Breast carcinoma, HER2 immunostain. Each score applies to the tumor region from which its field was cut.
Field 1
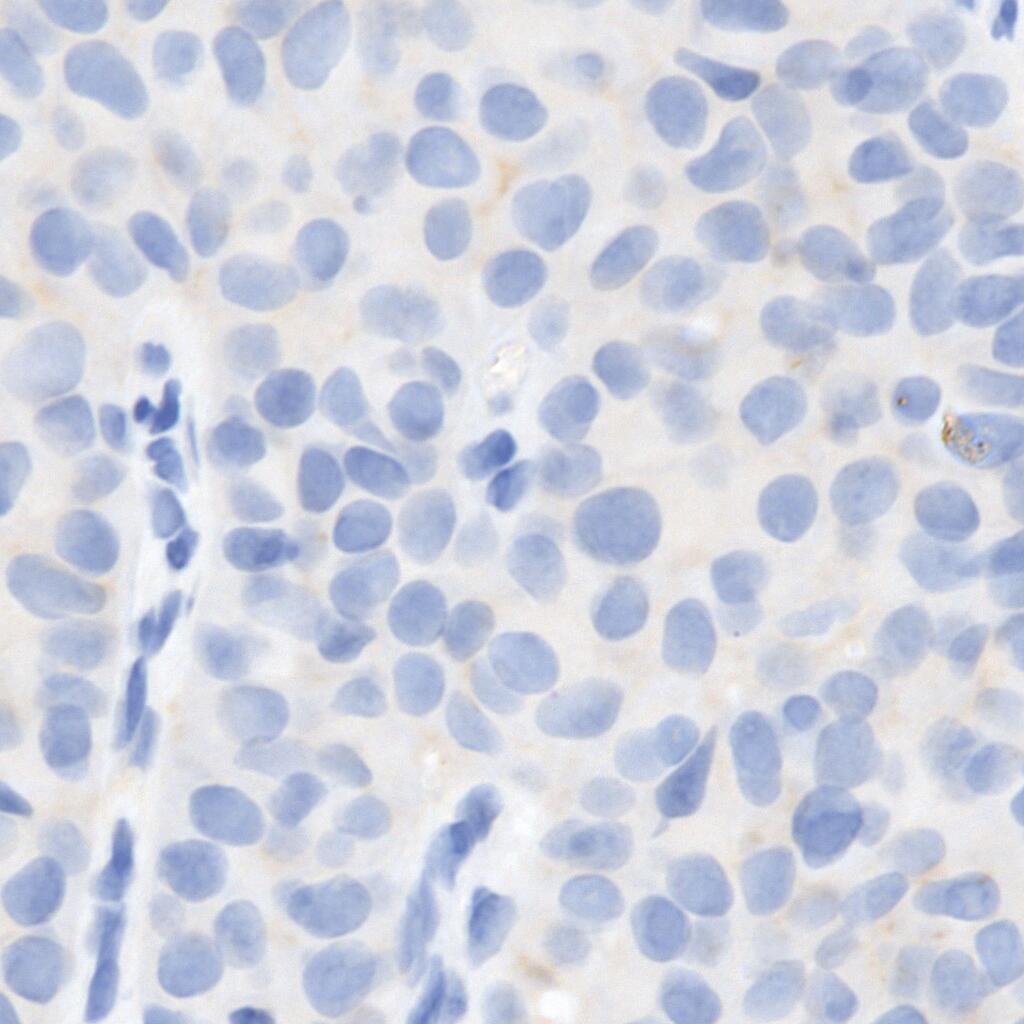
IHC score of the tumor region: 0
Interpretation: negative
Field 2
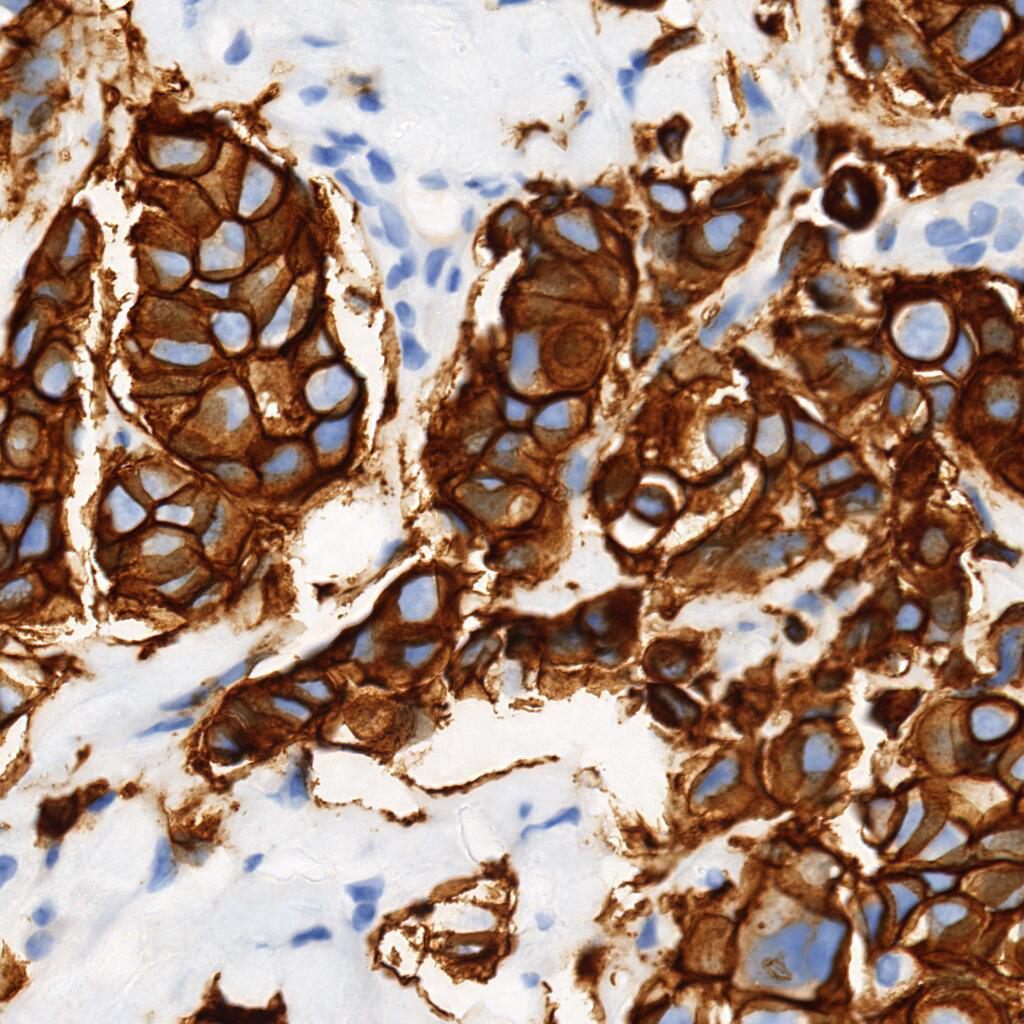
HER2 score of the region: 3+
Interpretation: positive